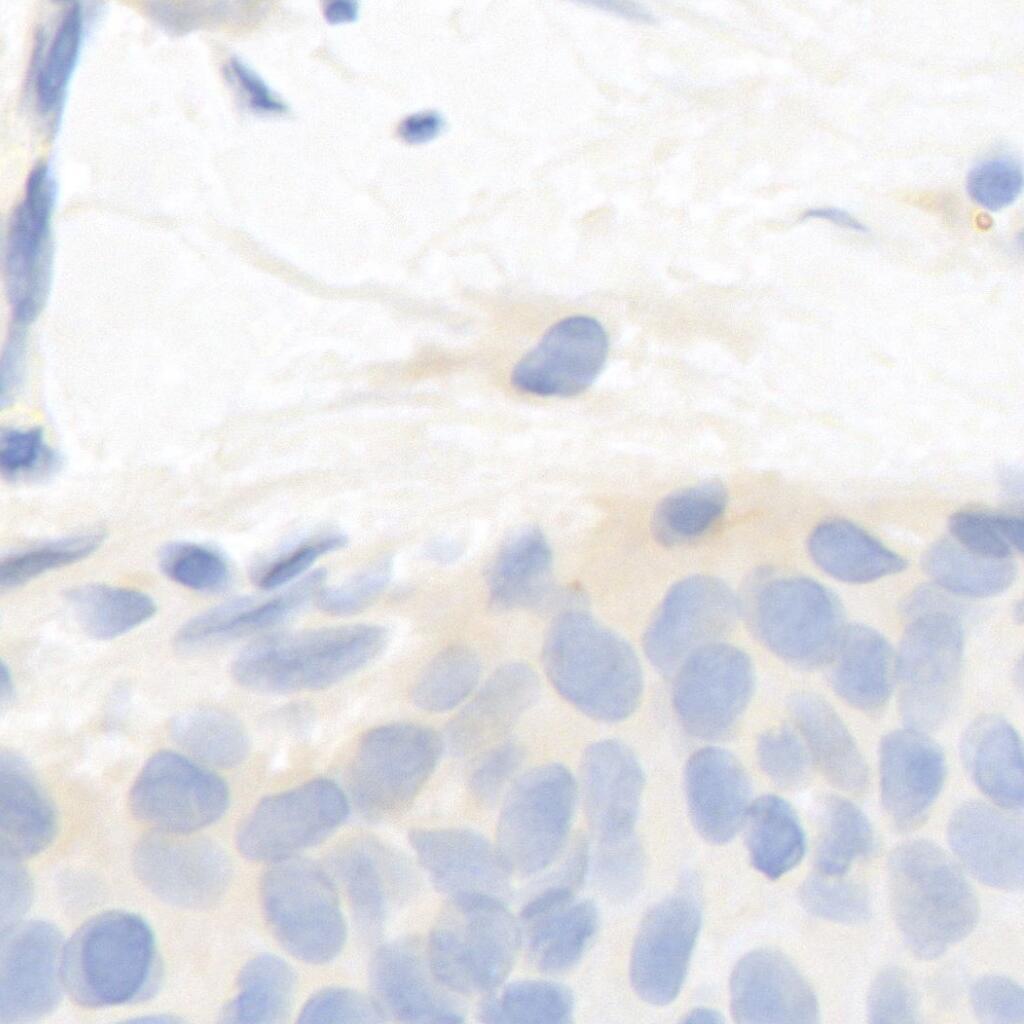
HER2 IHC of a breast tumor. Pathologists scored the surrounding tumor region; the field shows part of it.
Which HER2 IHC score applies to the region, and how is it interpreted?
The region scores 0, which is negative.